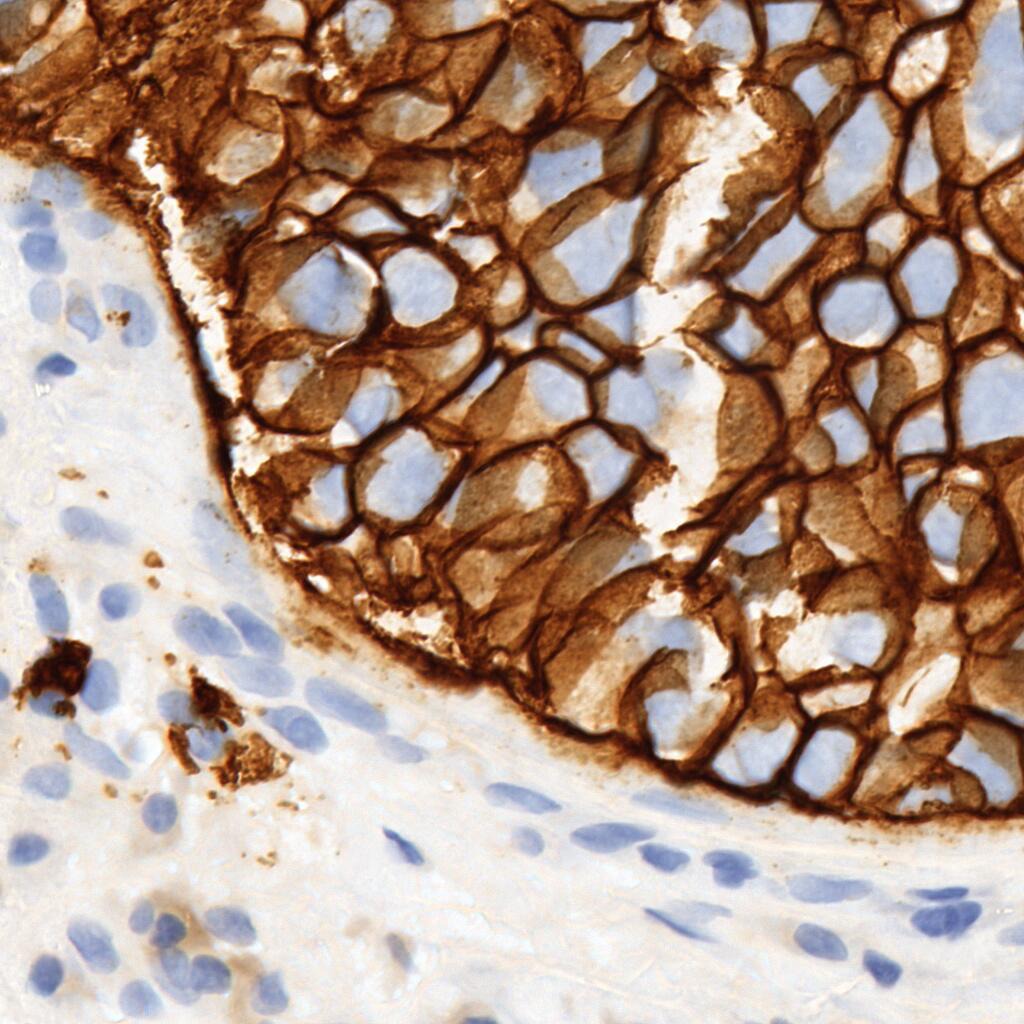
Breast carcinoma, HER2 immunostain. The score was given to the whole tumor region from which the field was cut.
IHC score of the tumor region: 3+
Interpretation: positive